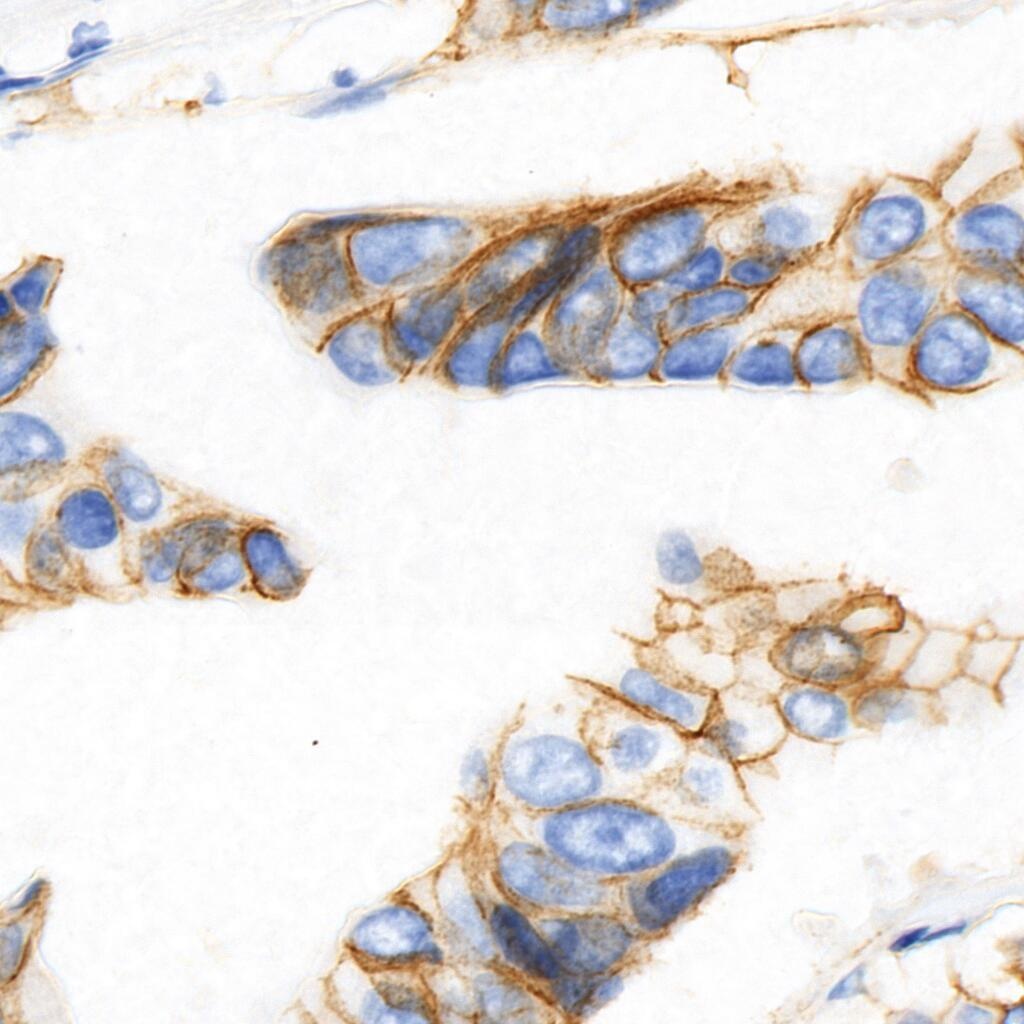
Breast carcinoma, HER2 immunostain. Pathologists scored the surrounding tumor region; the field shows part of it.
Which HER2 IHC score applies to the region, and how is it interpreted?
HER2 score of the region: 2+, equivocal.